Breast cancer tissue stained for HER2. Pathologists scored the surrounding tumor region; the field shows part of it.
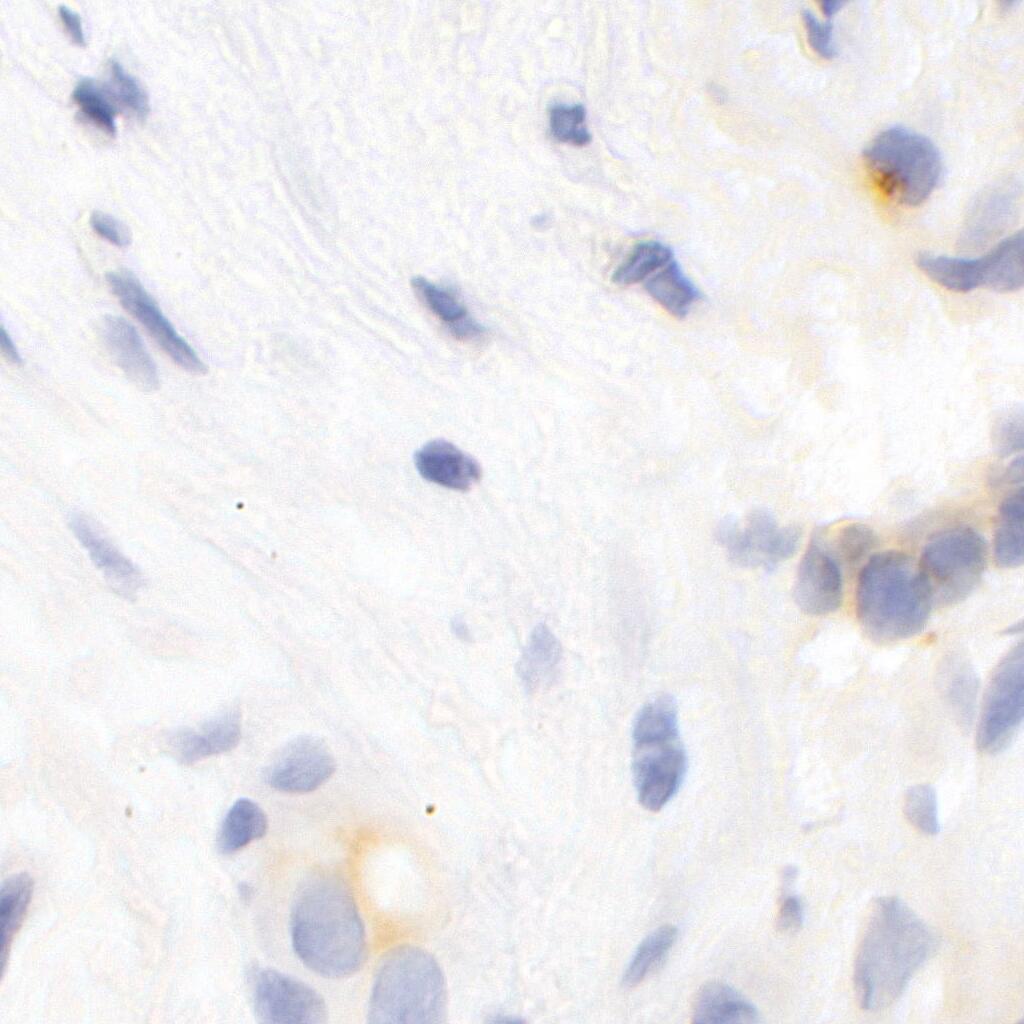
HER2 score of the region: 0
Interpretation: negative